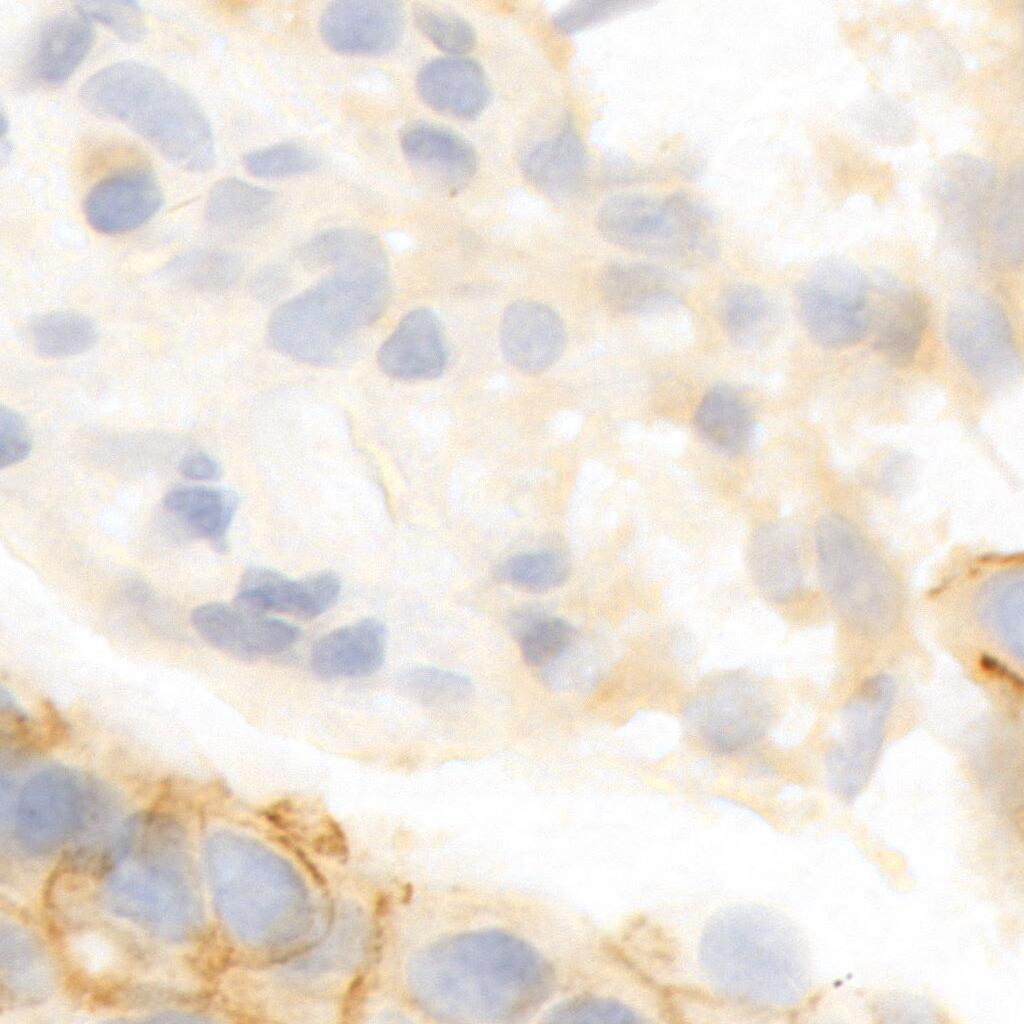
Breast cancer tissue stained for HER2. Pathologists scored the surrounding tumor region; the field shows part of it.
HER2 score of the region: 1+, negative. This score means faint or weak, incomplete membrane staining.